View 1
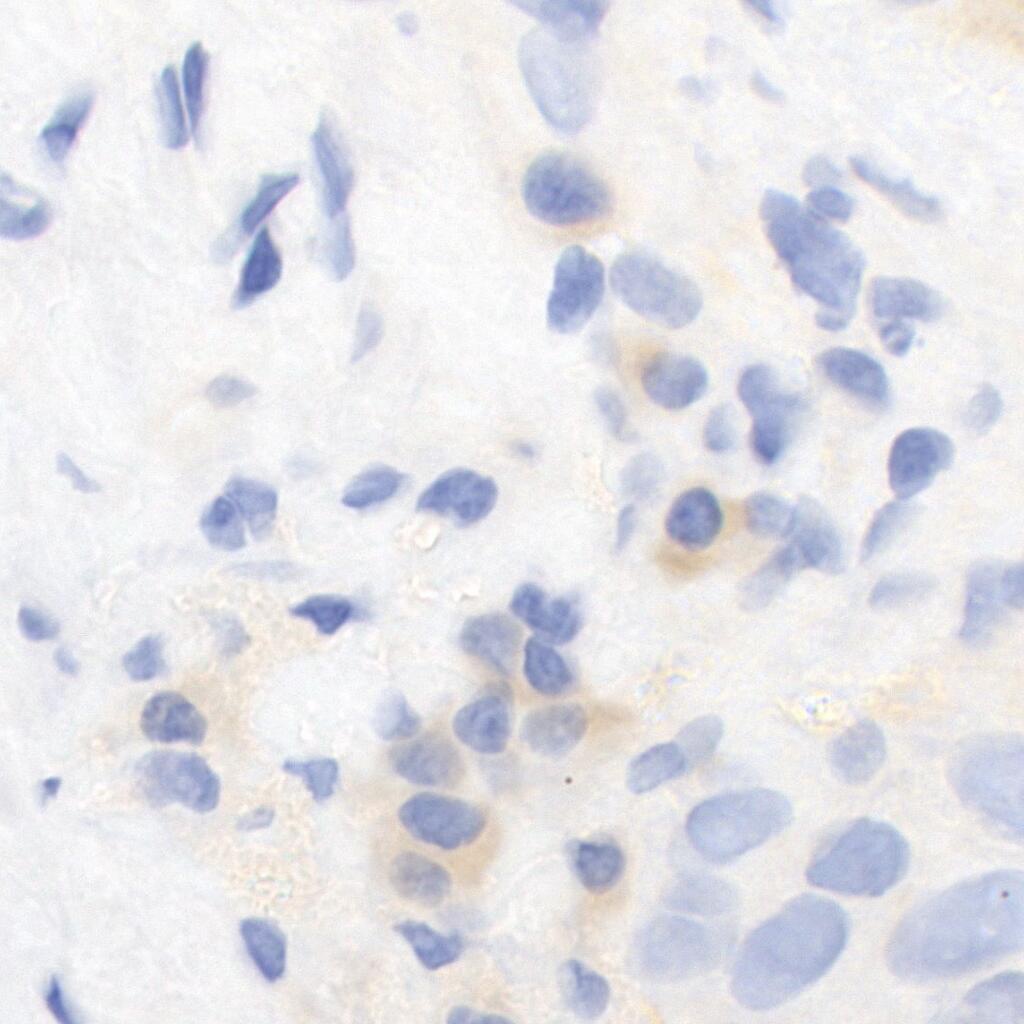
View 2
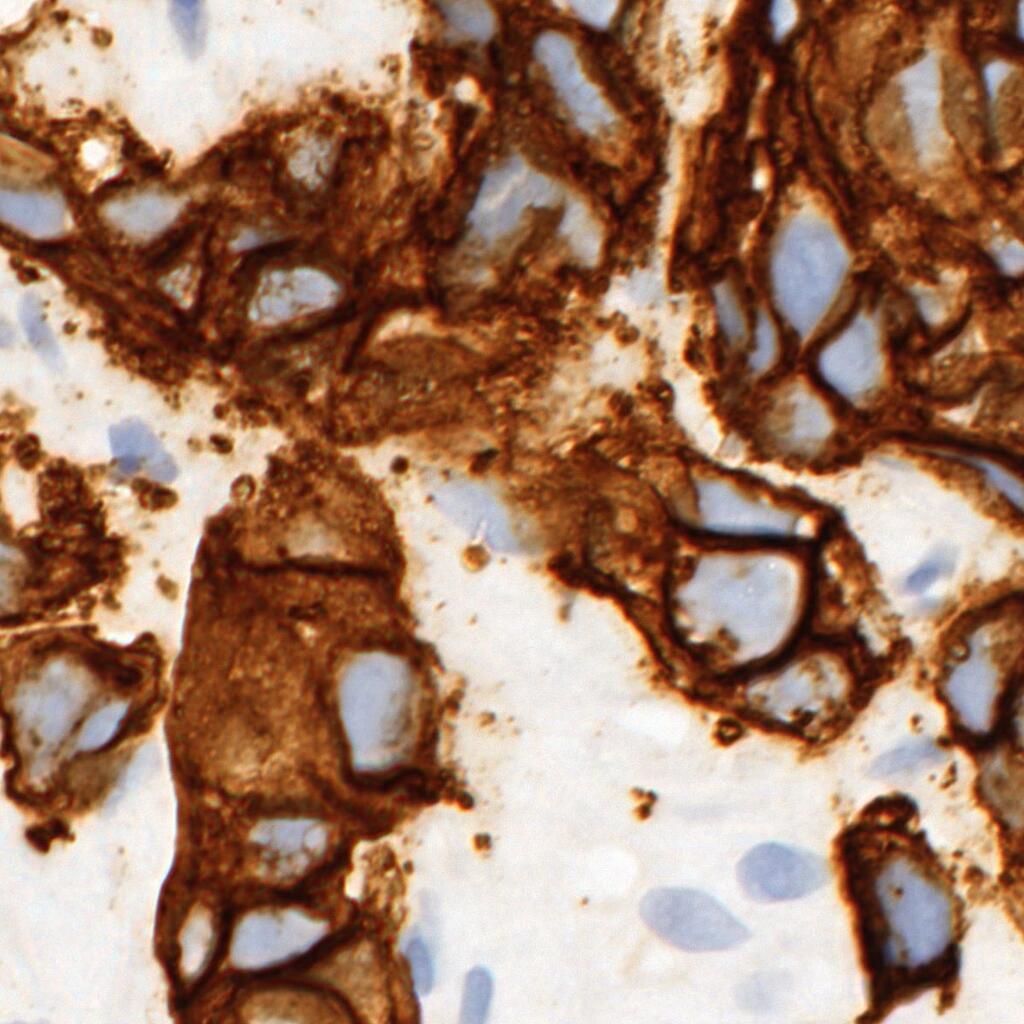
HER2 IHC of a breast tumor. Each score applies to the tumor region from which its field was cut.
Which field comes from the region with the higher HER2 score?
The region of View 2 (3+) scores higher than the region of View 1 (0).
View 1: negative.
View 2: positive.